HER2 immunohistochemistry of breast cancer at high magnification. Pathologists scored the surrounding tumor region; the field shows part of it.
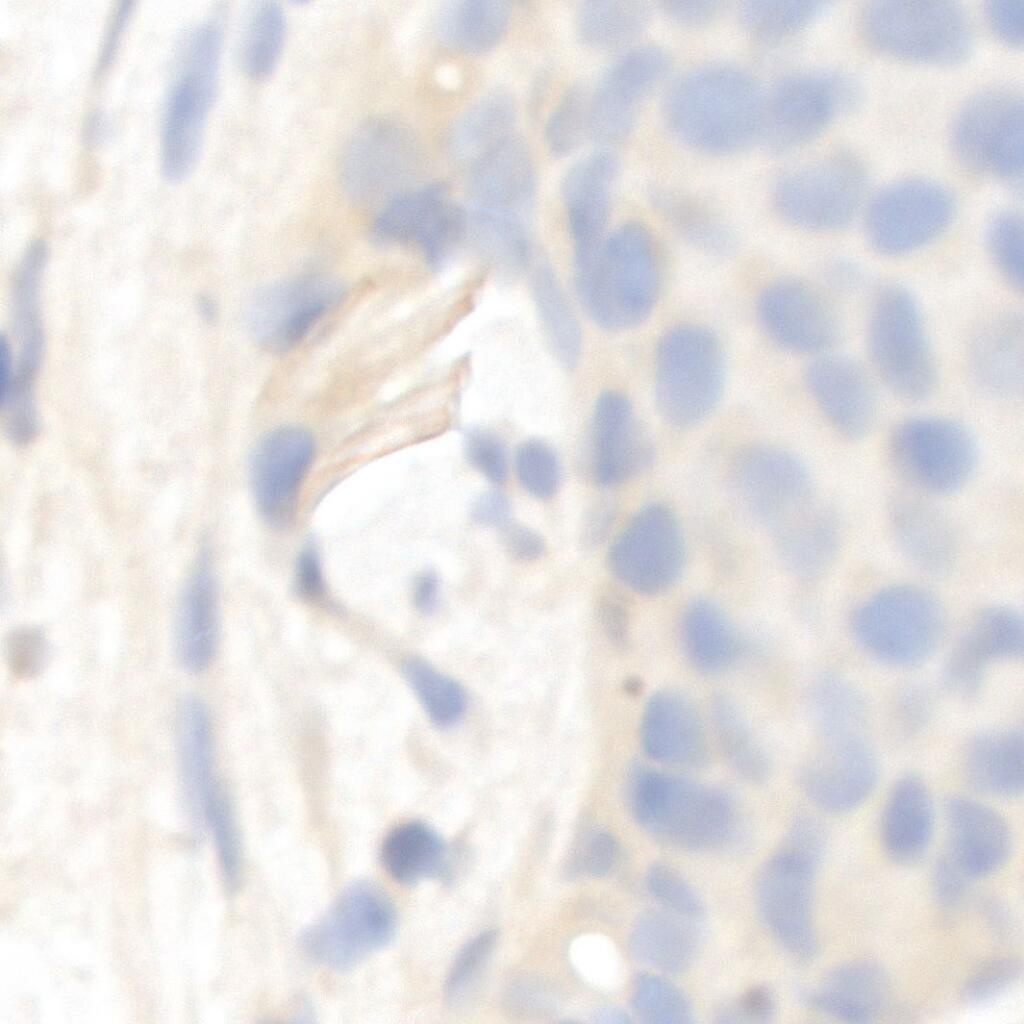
{"region_her2_ihc_score": "0", "interpretation": "negative"}